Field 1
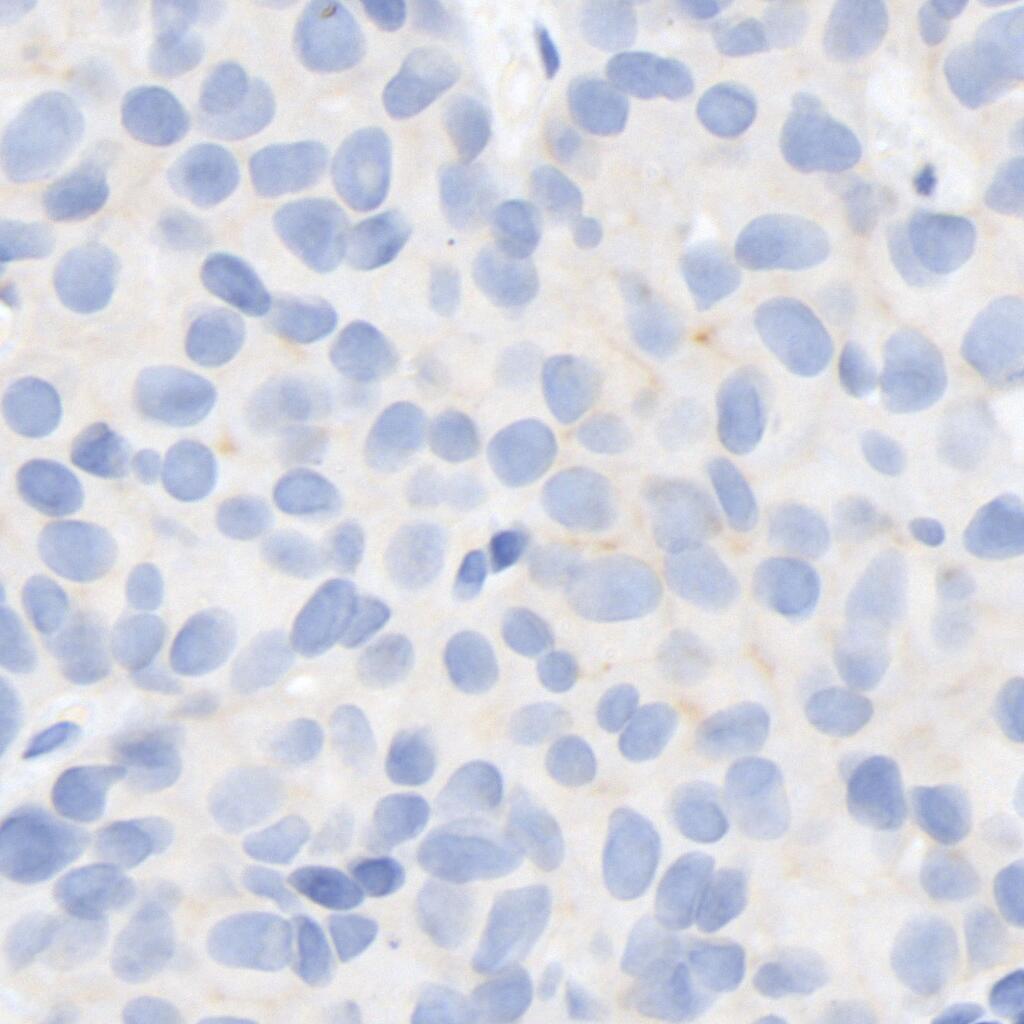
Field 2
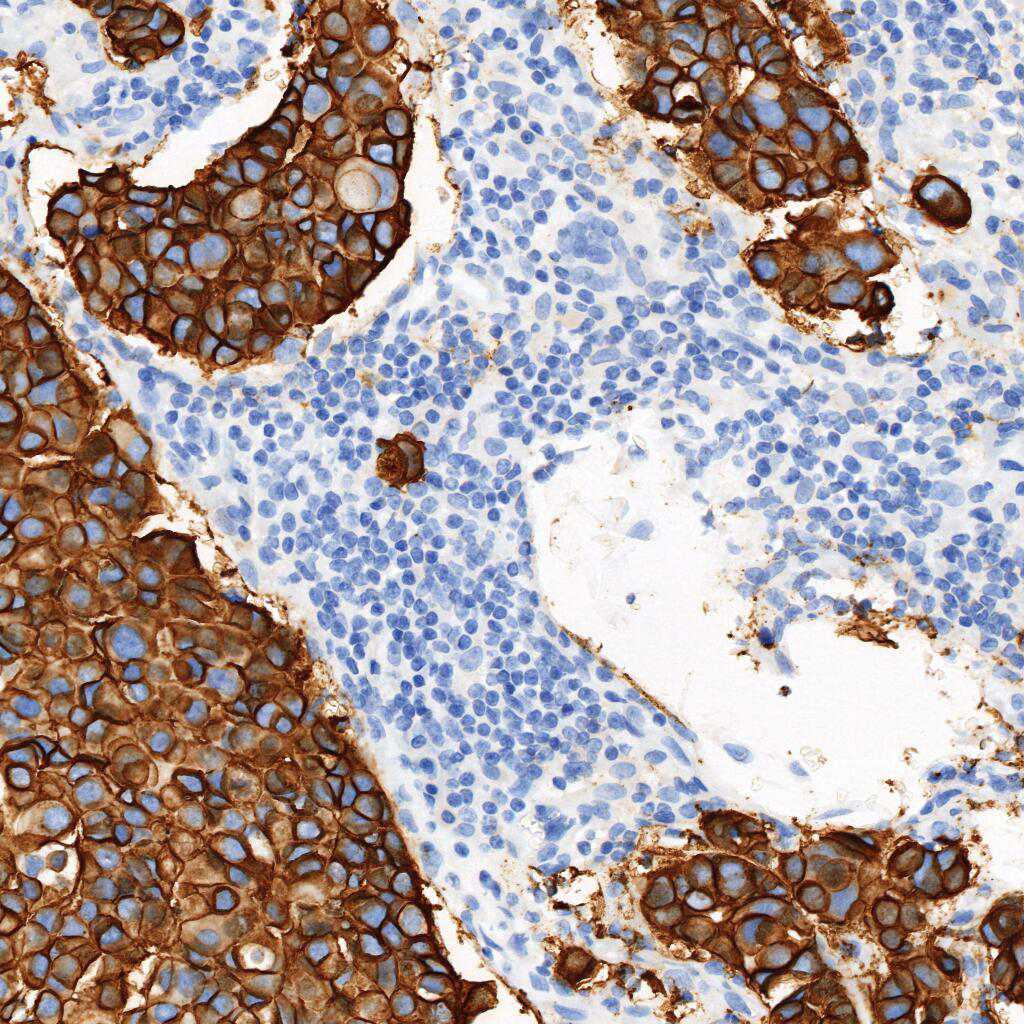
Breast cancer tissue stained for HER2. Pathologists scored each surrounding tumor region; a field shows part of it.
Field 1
IHC score of the tumor region: 0
Interpretation: negative
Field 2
HER2 score of the region: 3+
Interpretation: positive